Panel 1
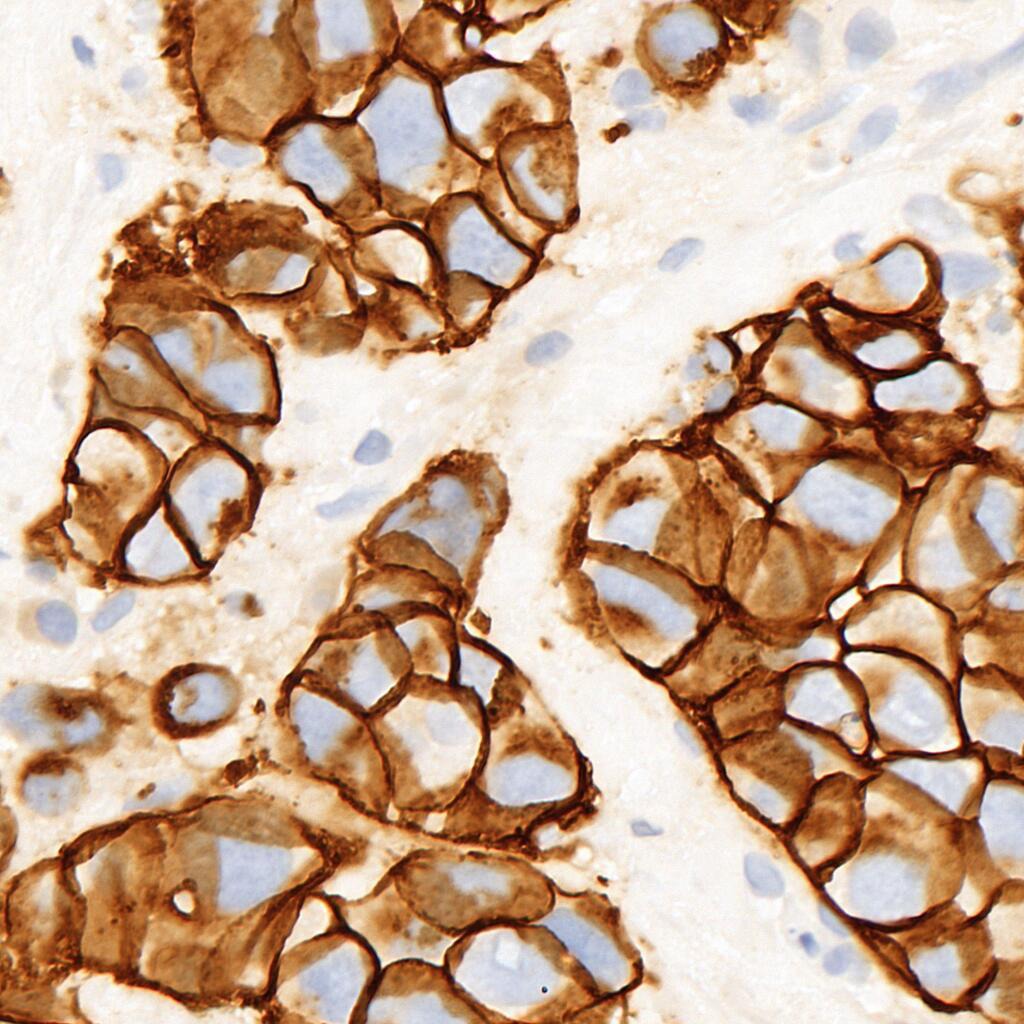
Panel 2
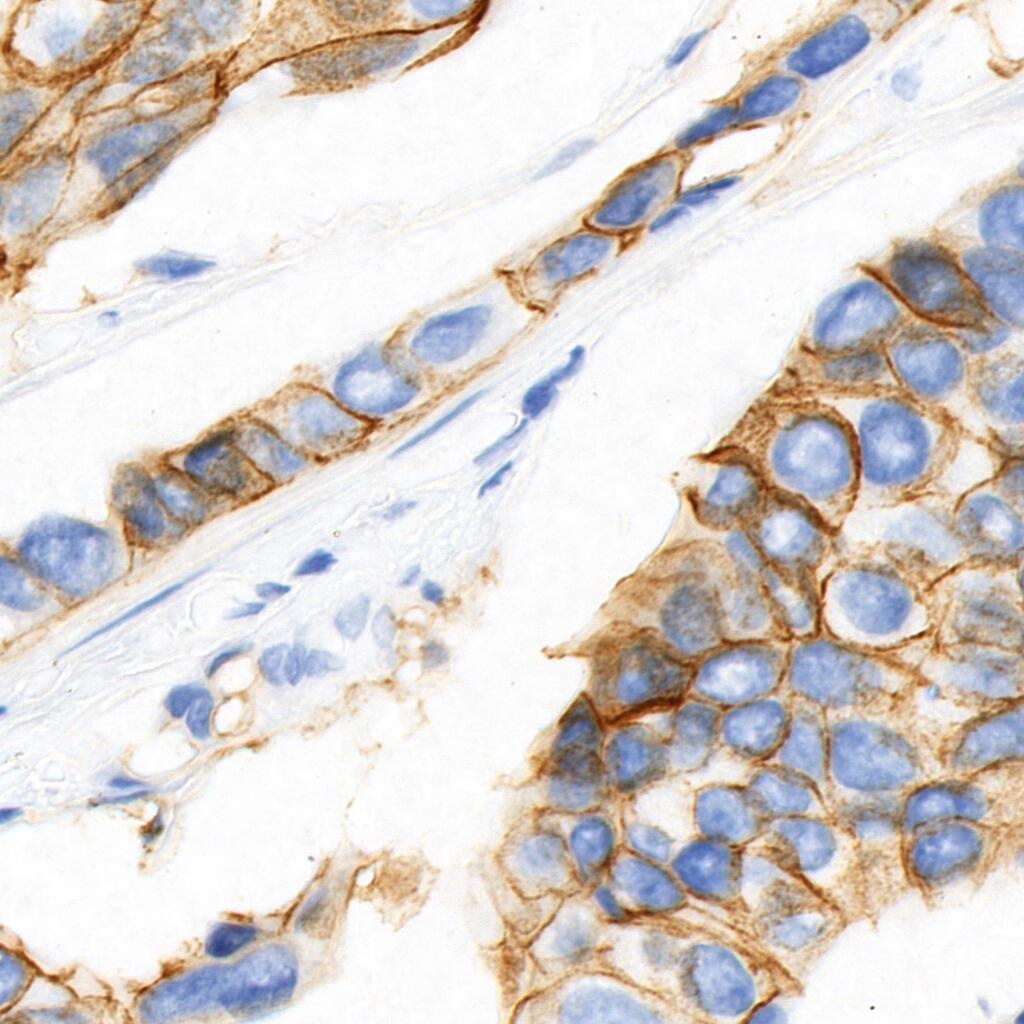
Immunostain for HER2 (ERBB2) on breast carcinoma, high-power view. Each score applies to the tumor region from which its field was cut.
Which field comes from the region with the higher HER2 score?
The region of Panel 1 (3+) scores higher than the region of Panel 2 (2+).
Panel 1: positive.
Panel 2: equivocal.